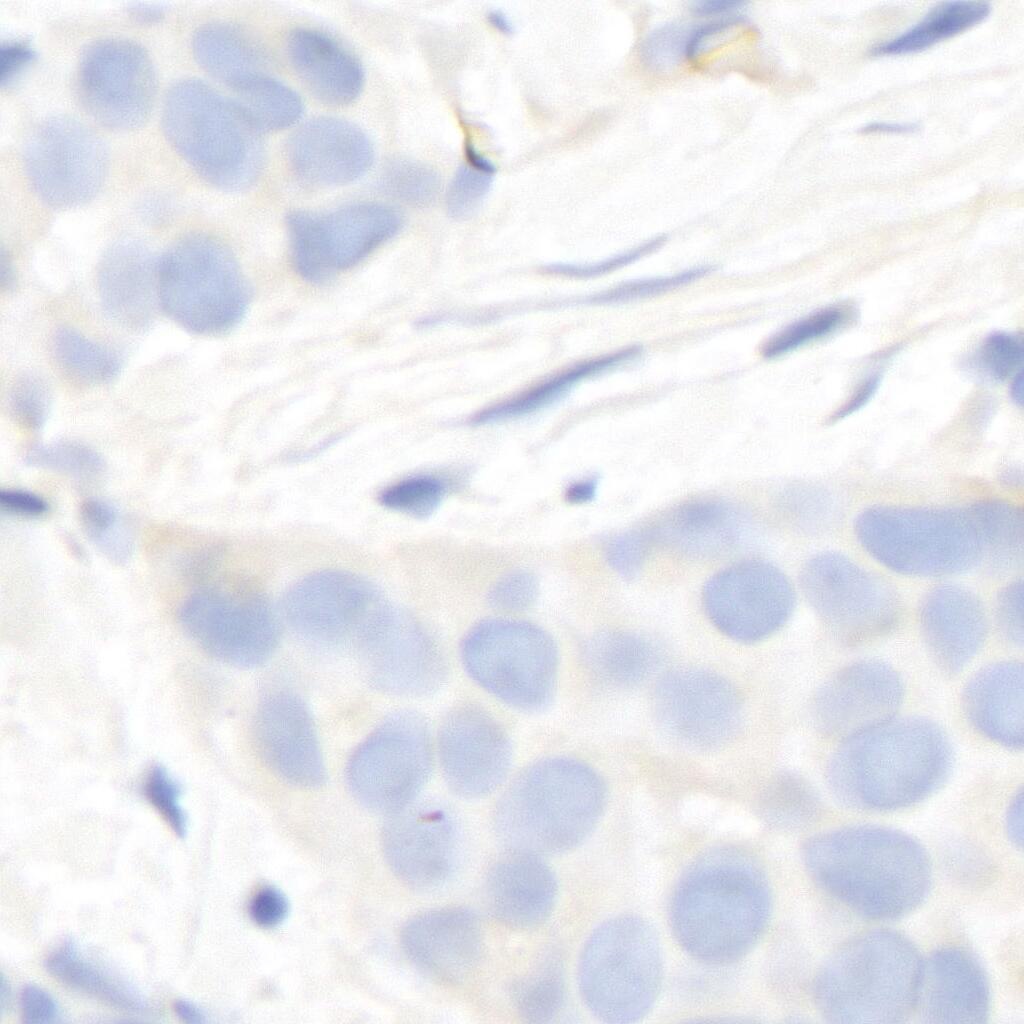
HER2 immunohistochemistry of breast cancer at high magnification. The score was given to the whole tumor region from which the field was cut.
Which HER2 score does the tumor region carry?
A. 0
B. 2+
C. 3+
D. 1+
A. 0